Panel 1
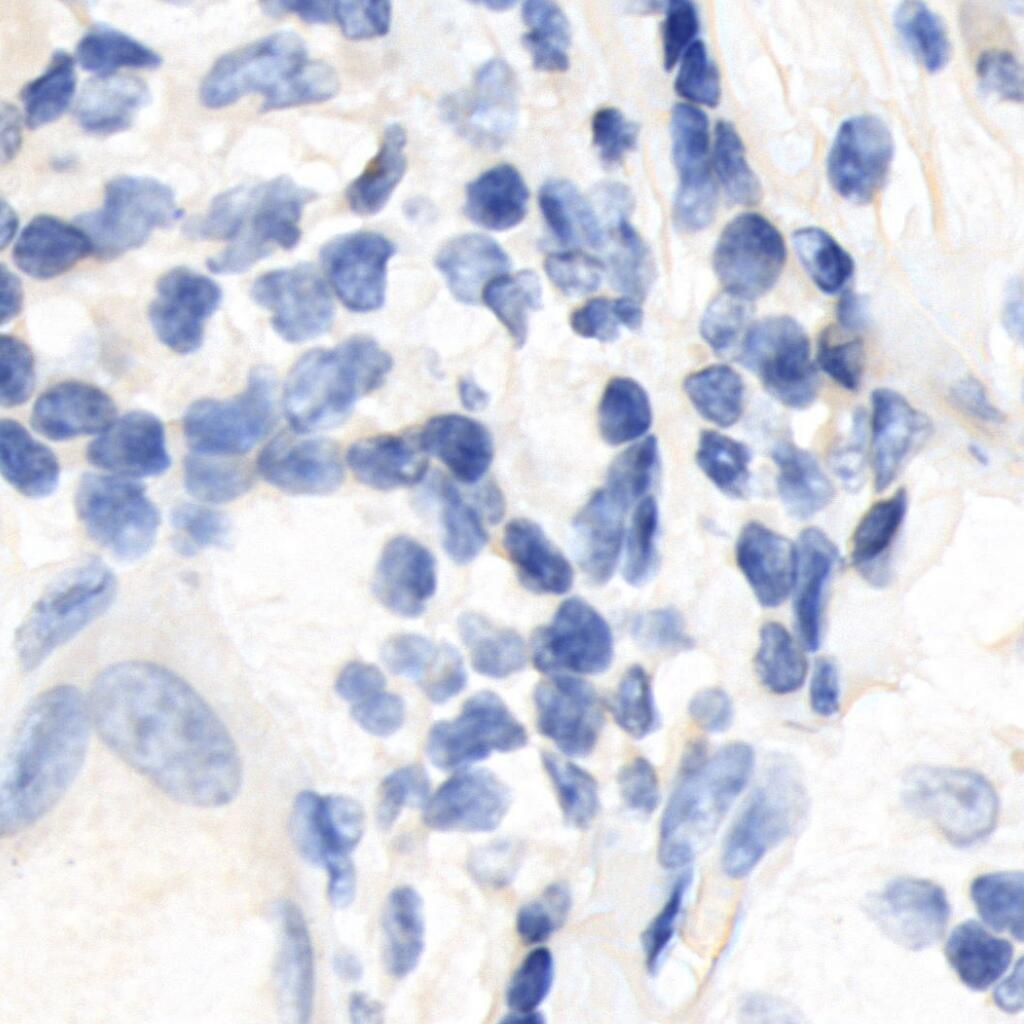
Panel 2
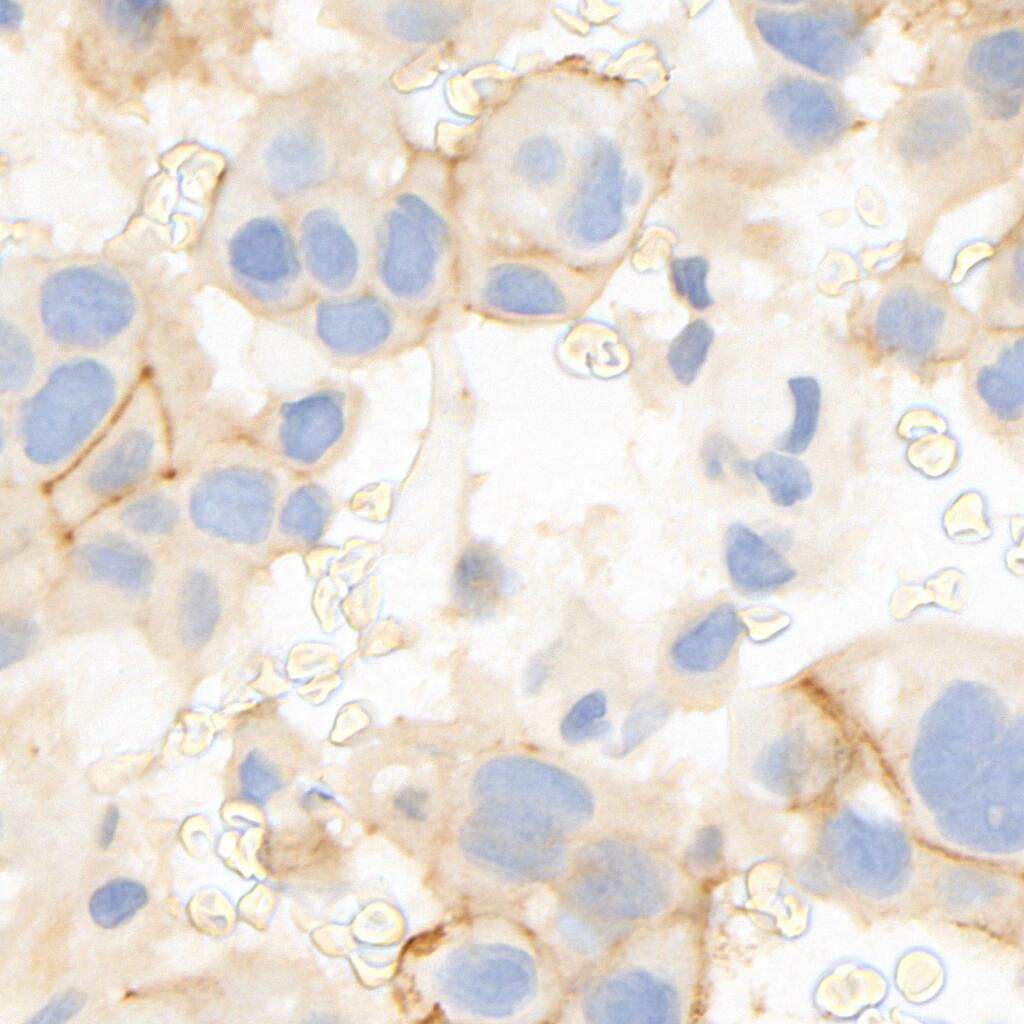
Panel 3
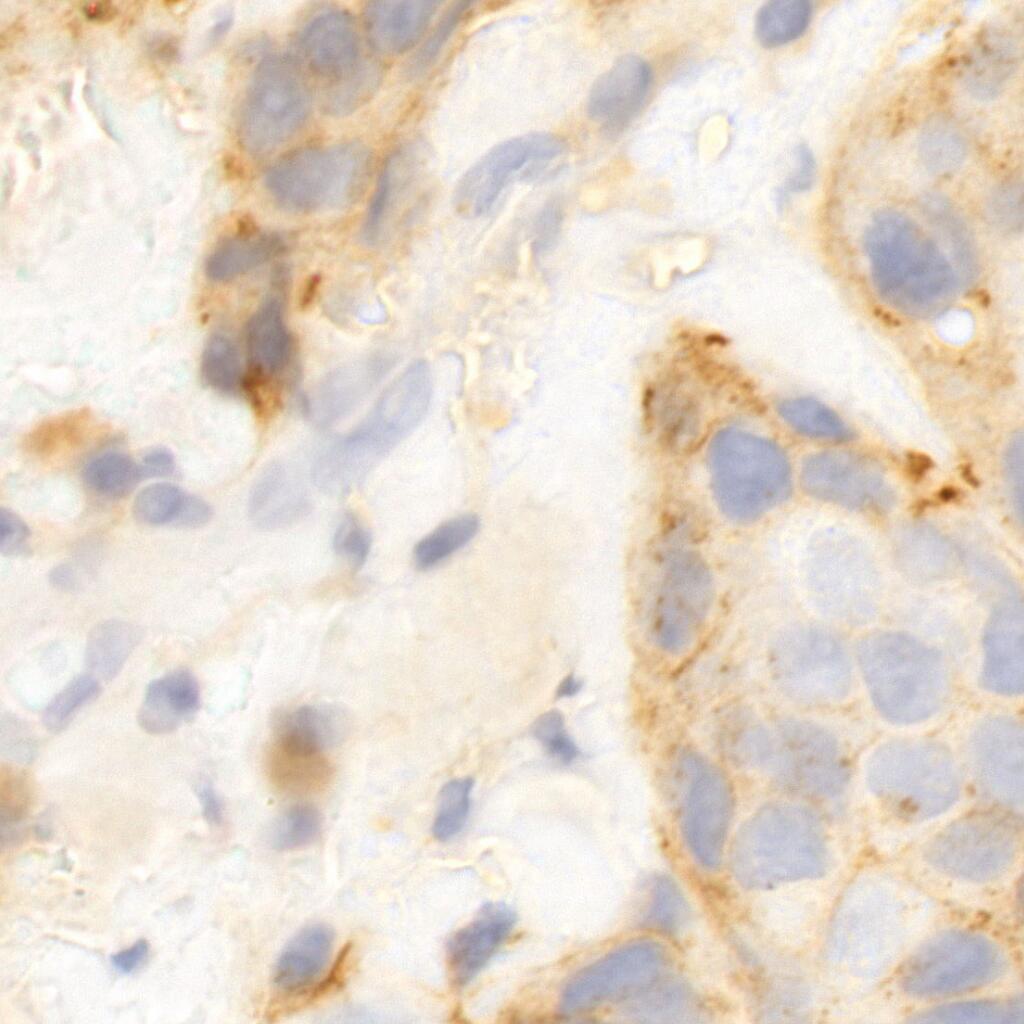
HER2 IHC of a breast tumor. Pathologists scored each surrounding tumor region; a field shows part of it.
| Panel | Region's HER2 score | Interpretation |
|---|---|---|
| 1 | 0 | negative |
| 2 | 1+ | negative |
| 3 | 1+ | negative |